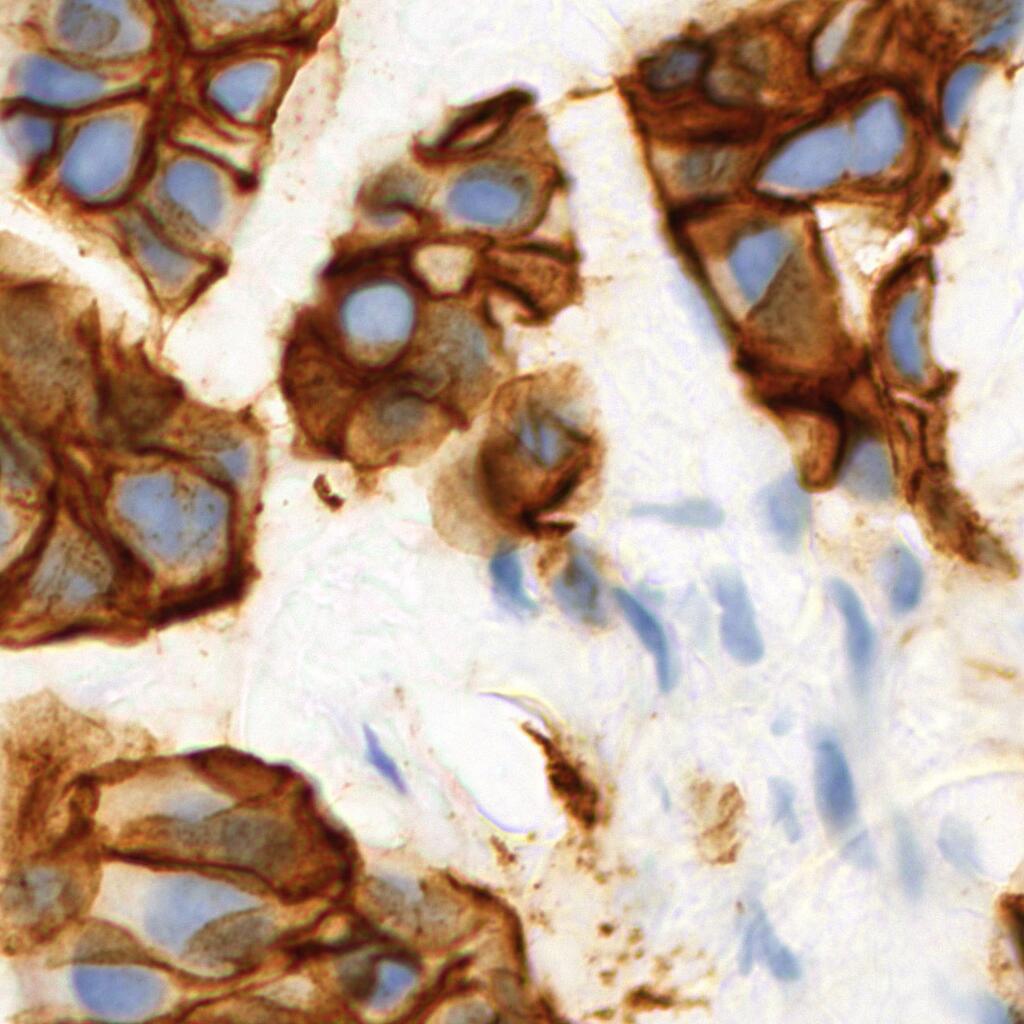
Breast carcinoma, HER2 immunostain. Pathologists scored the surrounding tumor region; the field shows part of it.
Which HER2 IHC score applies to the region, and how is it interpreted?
The region scores 3+, which is positive.